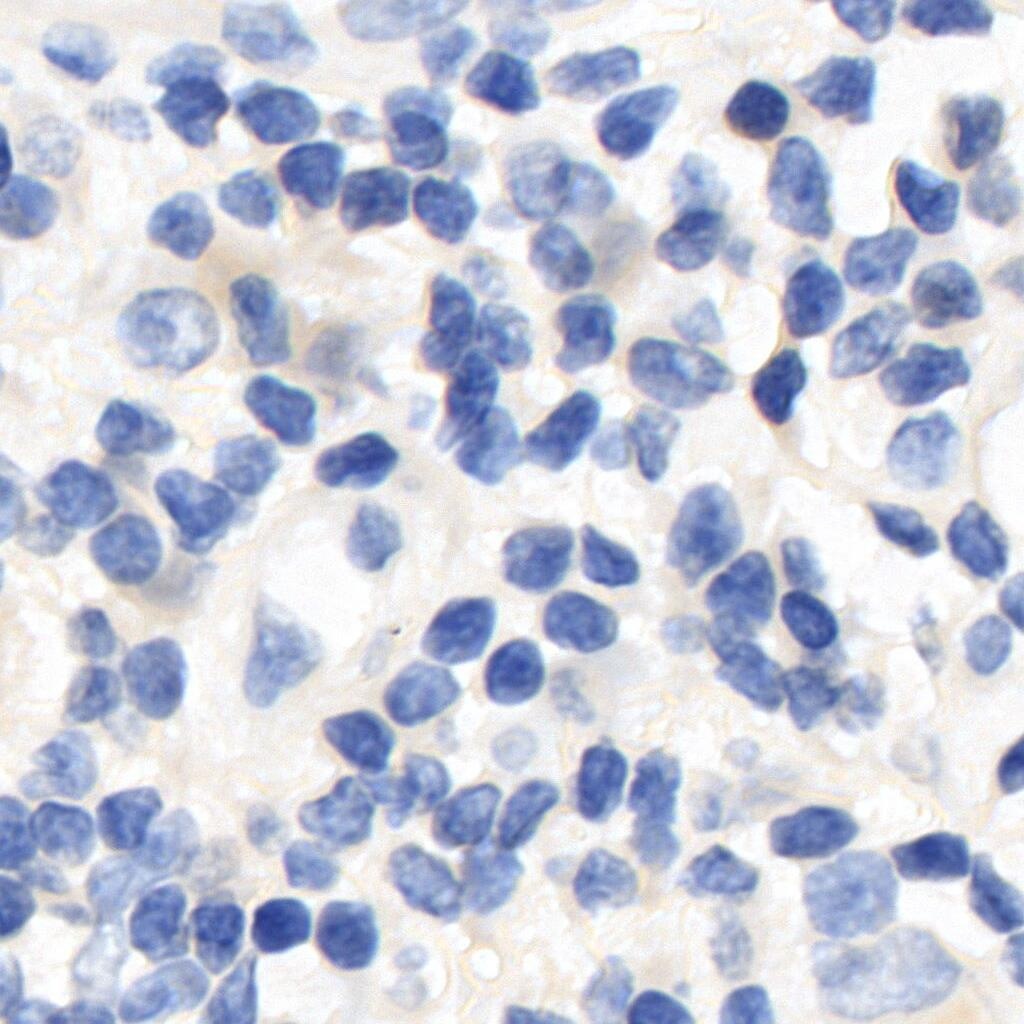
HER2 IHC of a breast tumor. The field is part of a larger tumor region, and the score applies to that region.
Region's HER2 IHC score: 0
Interpretation: negative